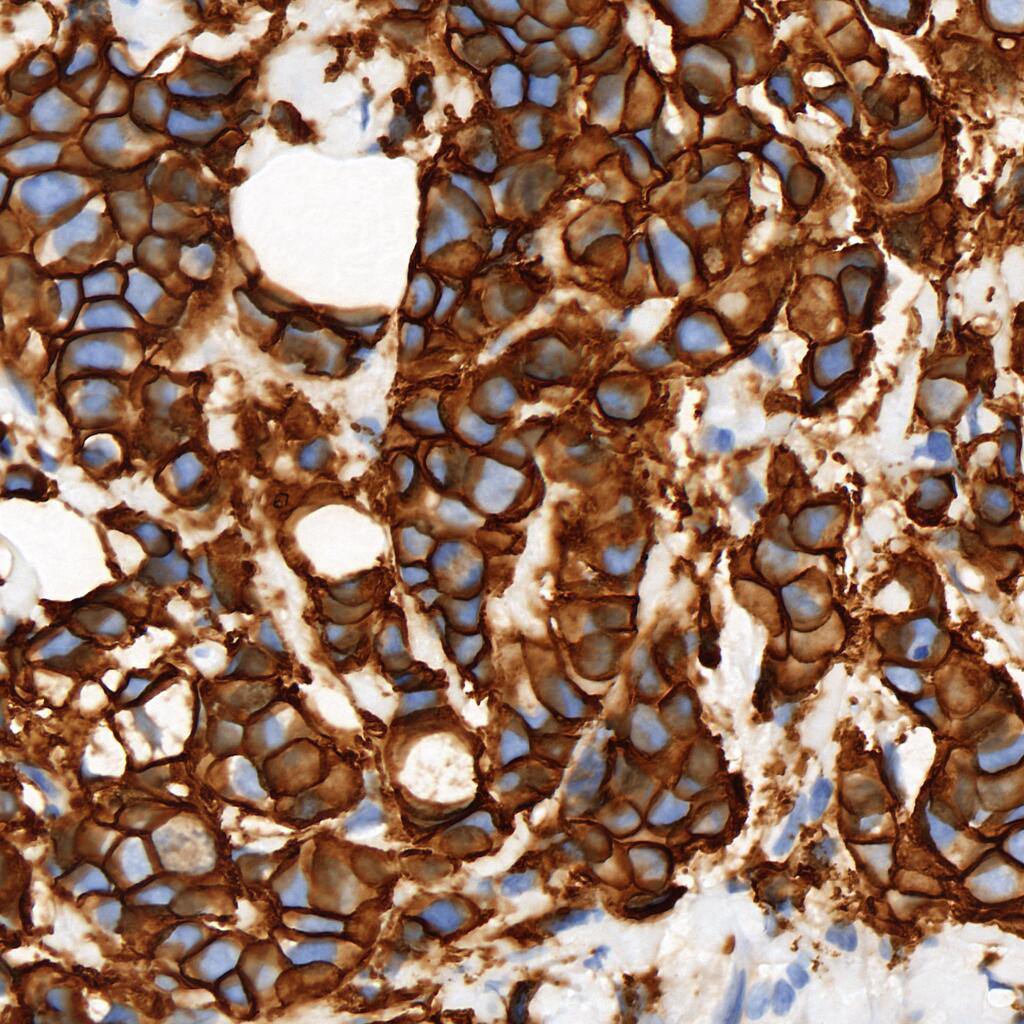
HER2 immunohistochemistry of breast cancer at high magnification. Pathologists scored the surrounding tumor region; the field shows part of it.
Region's HER2 IHC score: 3+
Interpretation: positive